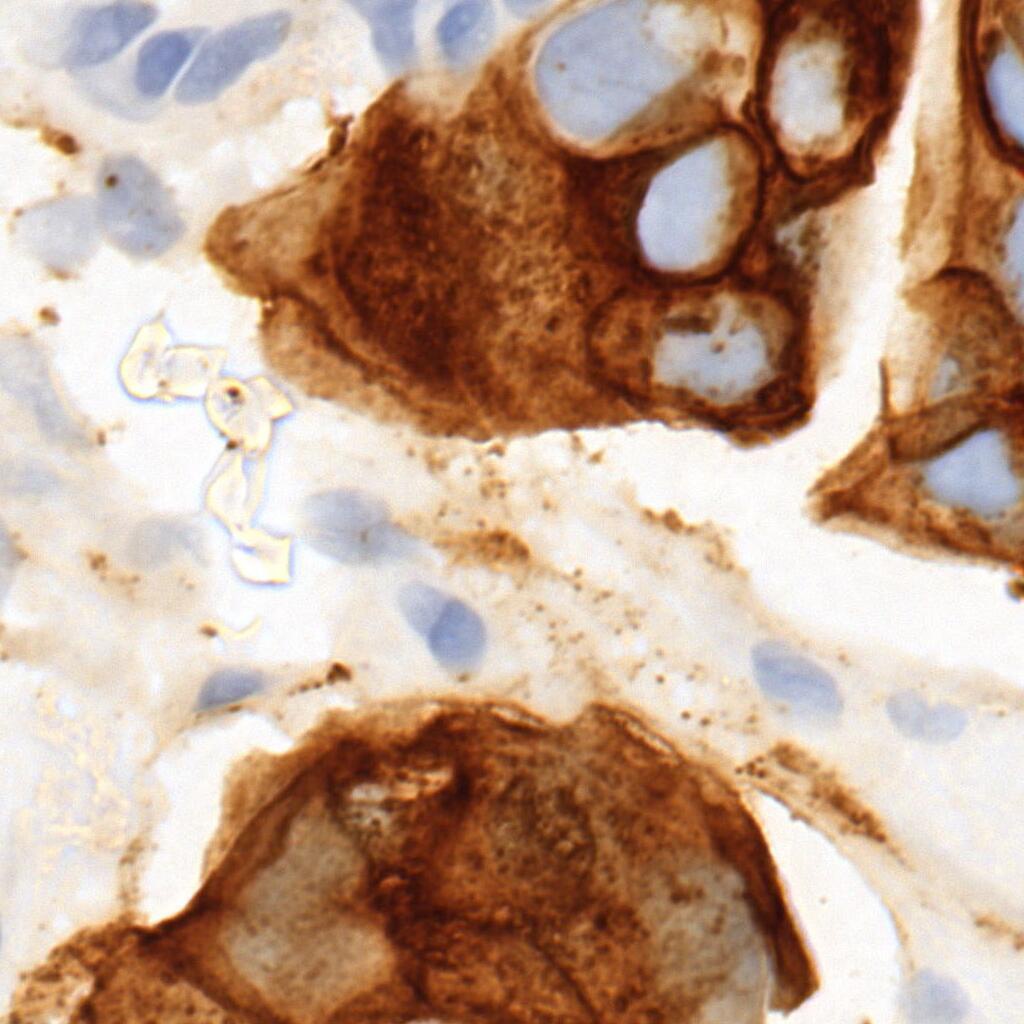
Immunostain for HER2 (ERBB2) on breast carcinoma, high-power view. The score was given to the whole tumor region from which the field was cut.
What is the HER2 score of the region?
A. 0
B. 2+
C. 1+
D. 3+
D. 3+